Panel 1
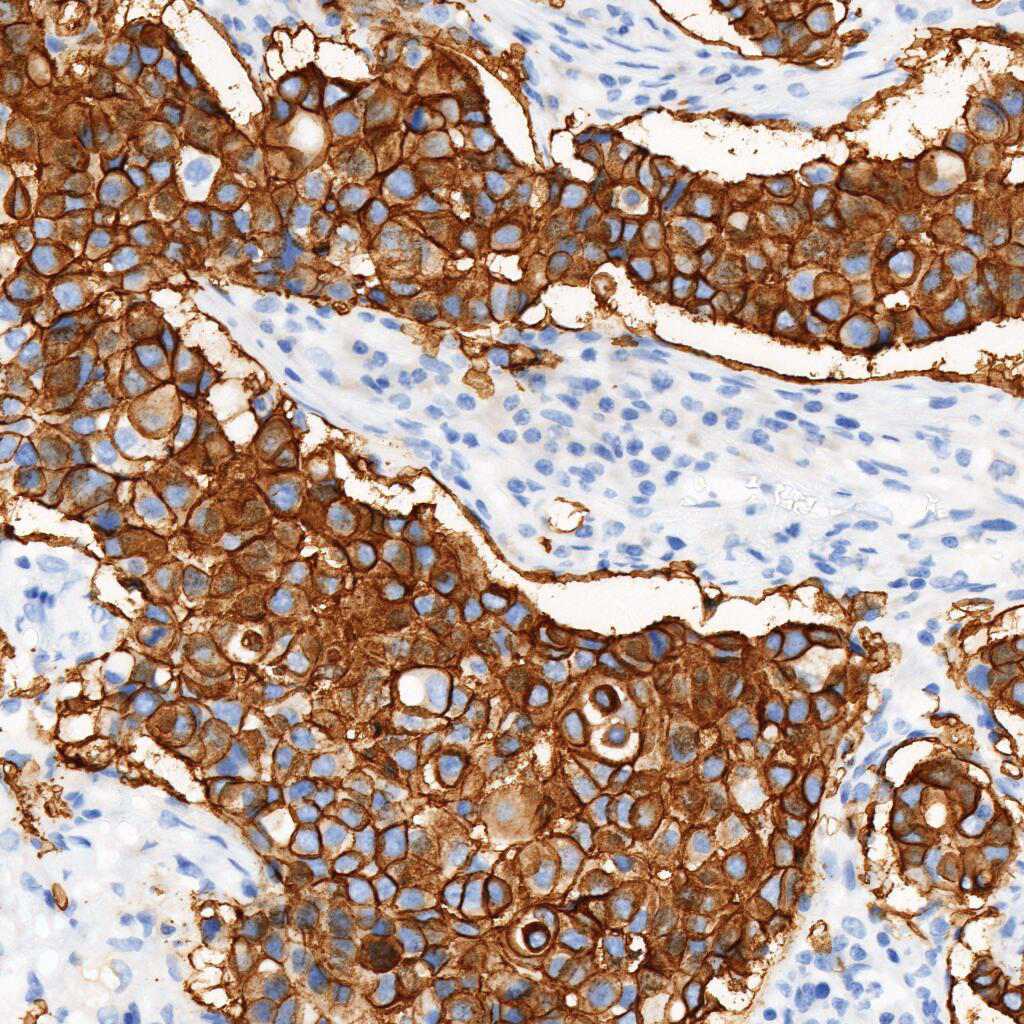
HER2 immunohistochemistry of breast cancer at high magnification.
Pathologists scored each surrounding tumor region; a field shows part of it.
HER2 score of the region: 3+, positive. This score means intense, complete circumferential membrane staining in over 10% of tumor cells.
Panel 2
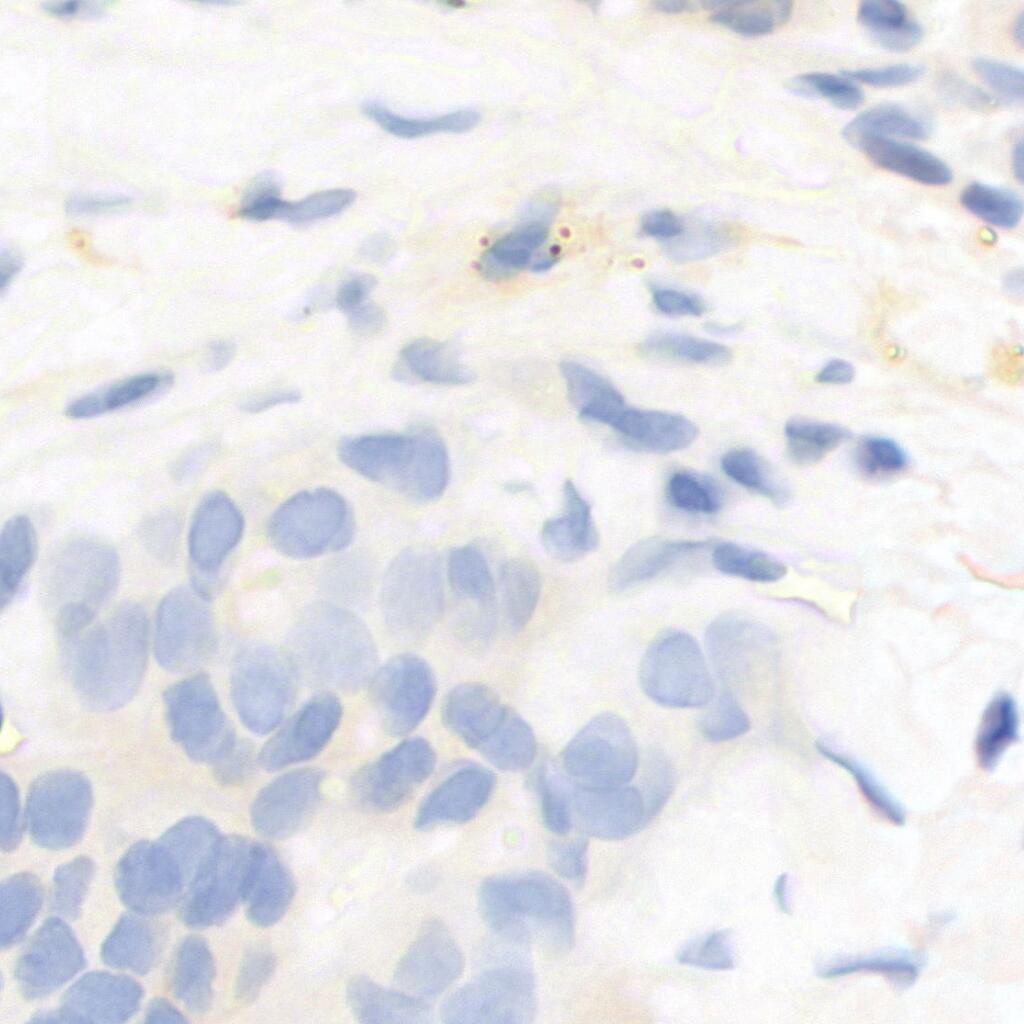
The region is negative for HER2 by immunohistochemistry (score 0).